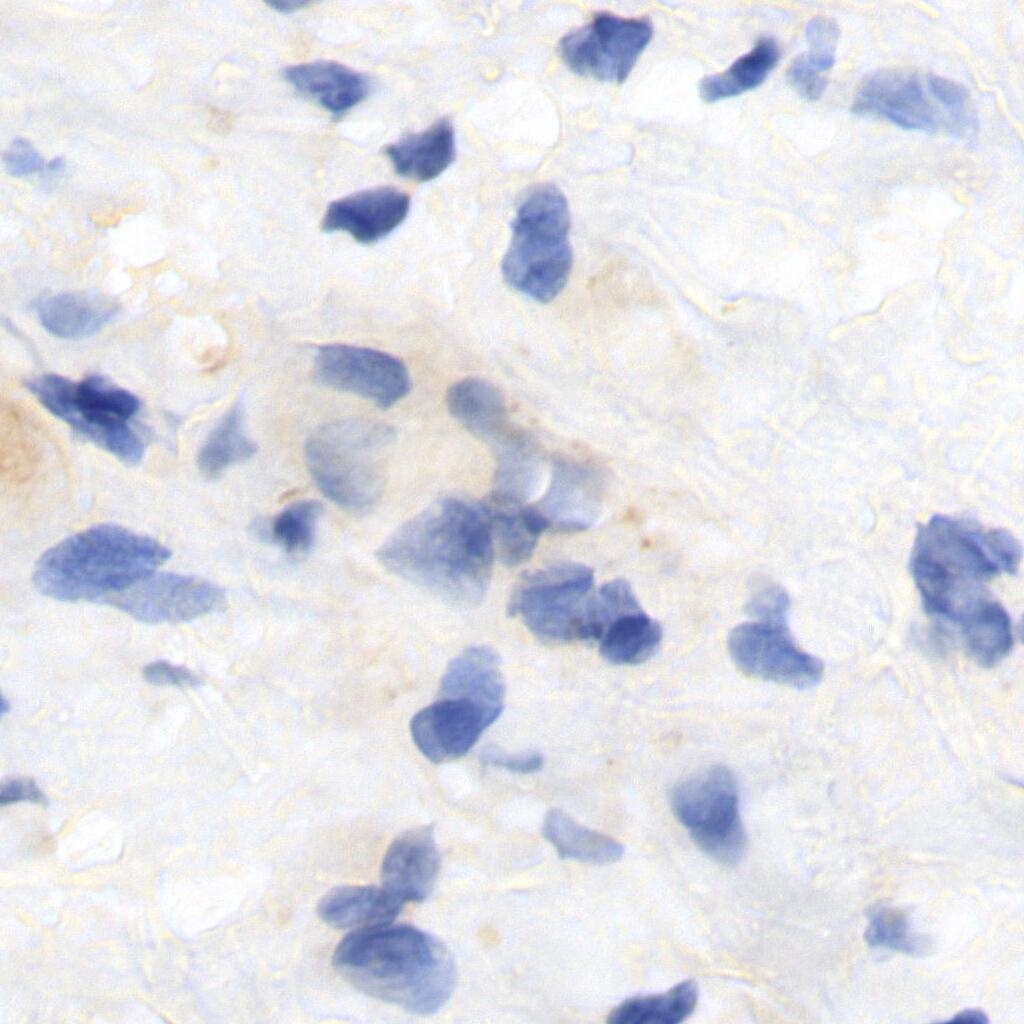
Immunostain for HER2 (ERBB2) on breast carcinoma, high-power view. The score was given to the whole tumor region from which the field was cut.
IHC score of the tumor region: 0
Interpretation: negative